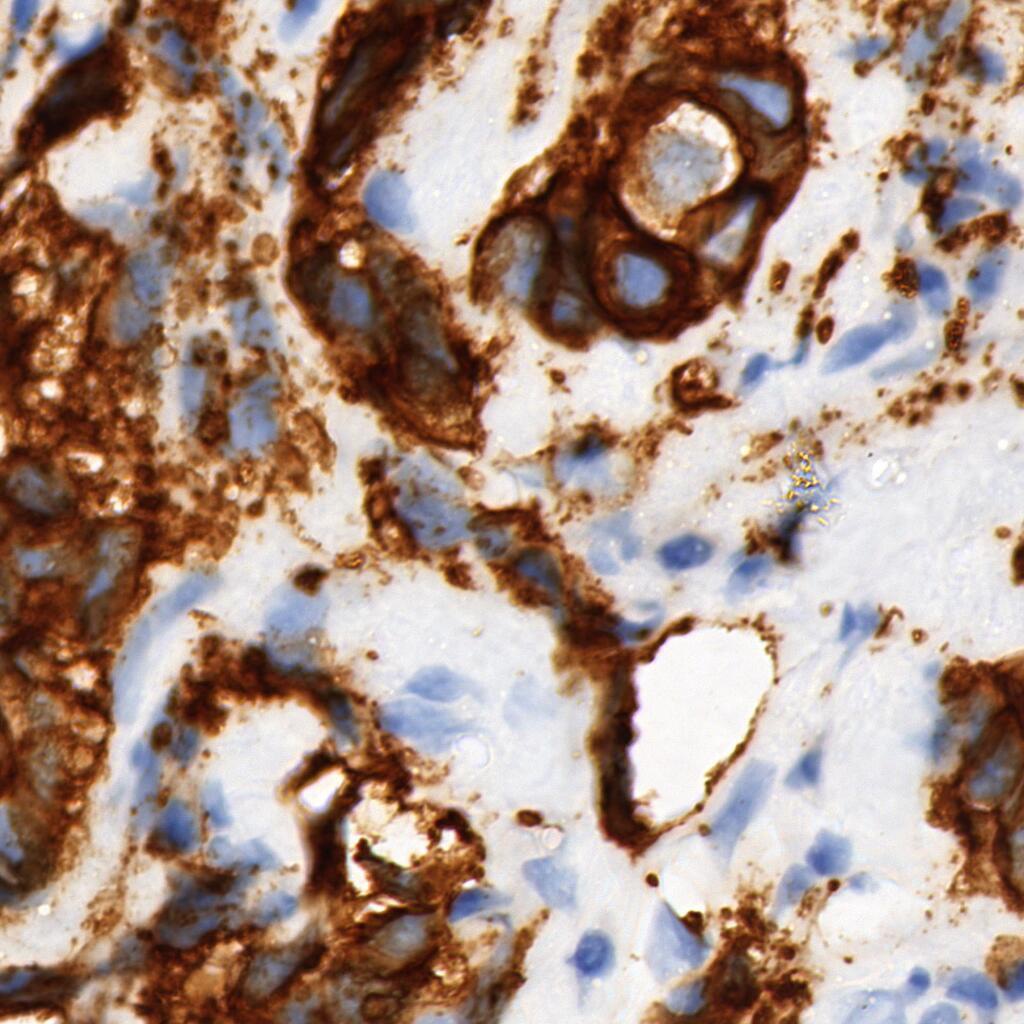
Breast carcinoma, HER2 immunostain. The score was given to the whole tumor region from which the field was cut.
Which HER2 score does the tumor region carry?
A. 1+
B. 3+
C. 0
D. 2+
B. 3+